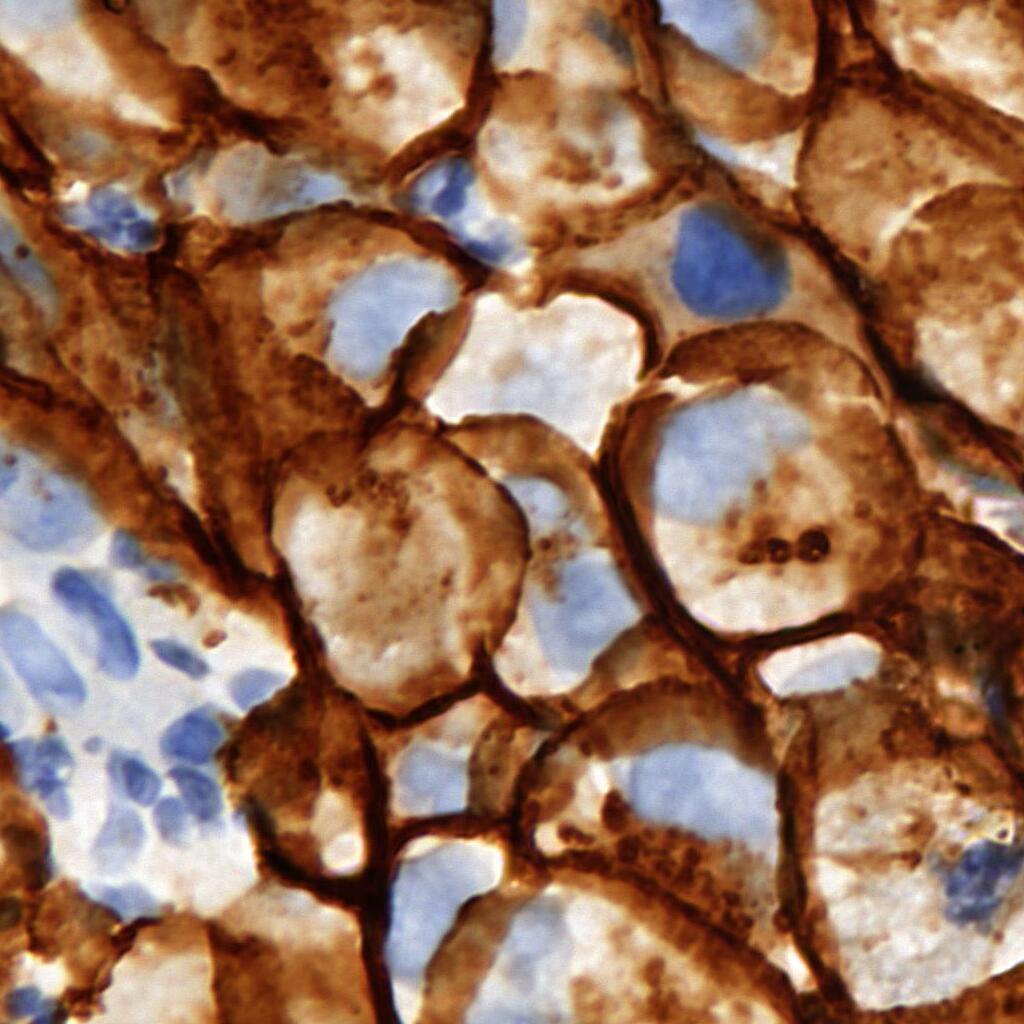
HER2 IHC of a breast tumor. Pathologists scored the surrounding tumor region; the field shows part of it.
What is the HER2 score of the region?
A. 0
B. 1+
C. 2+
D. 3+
D. 3+